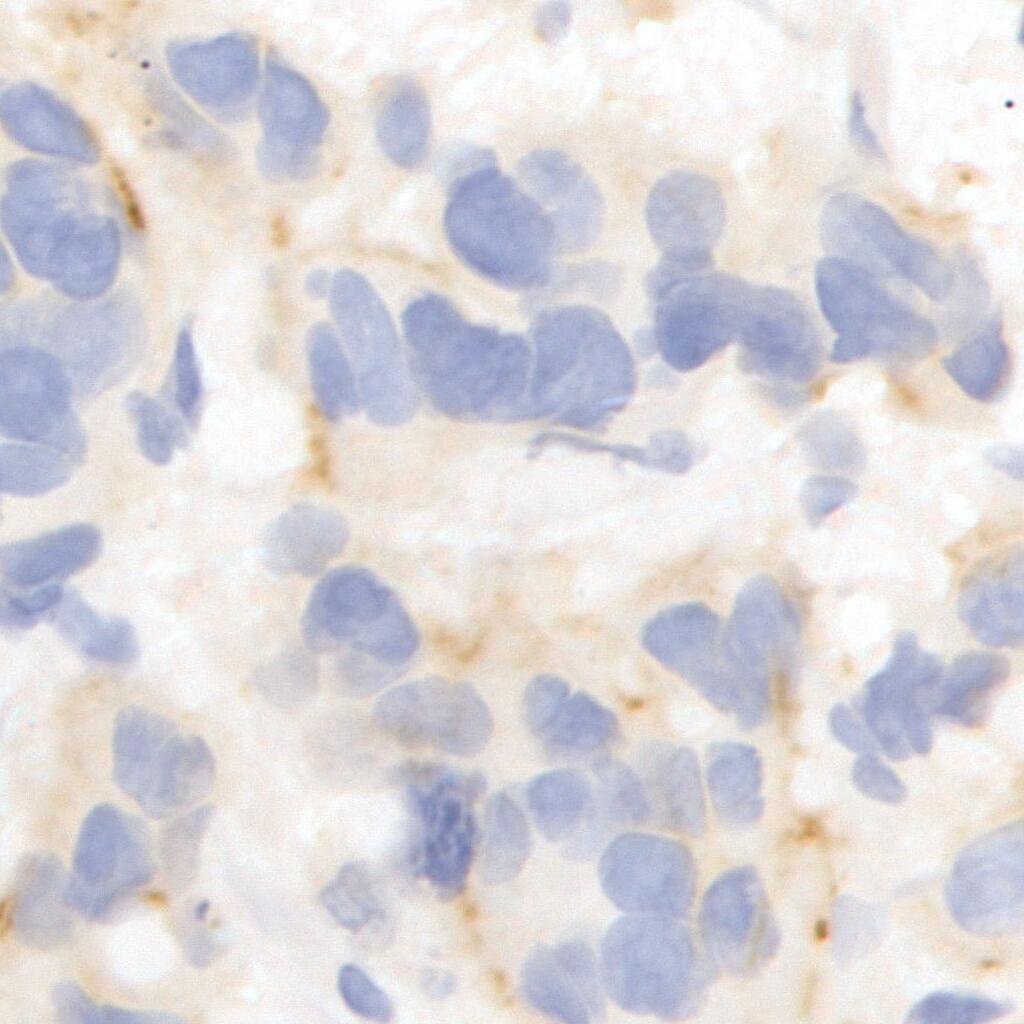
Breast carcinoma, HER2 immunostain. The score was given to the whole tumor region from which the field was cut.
HER2 score of the region: 1+
Interpretation: negative